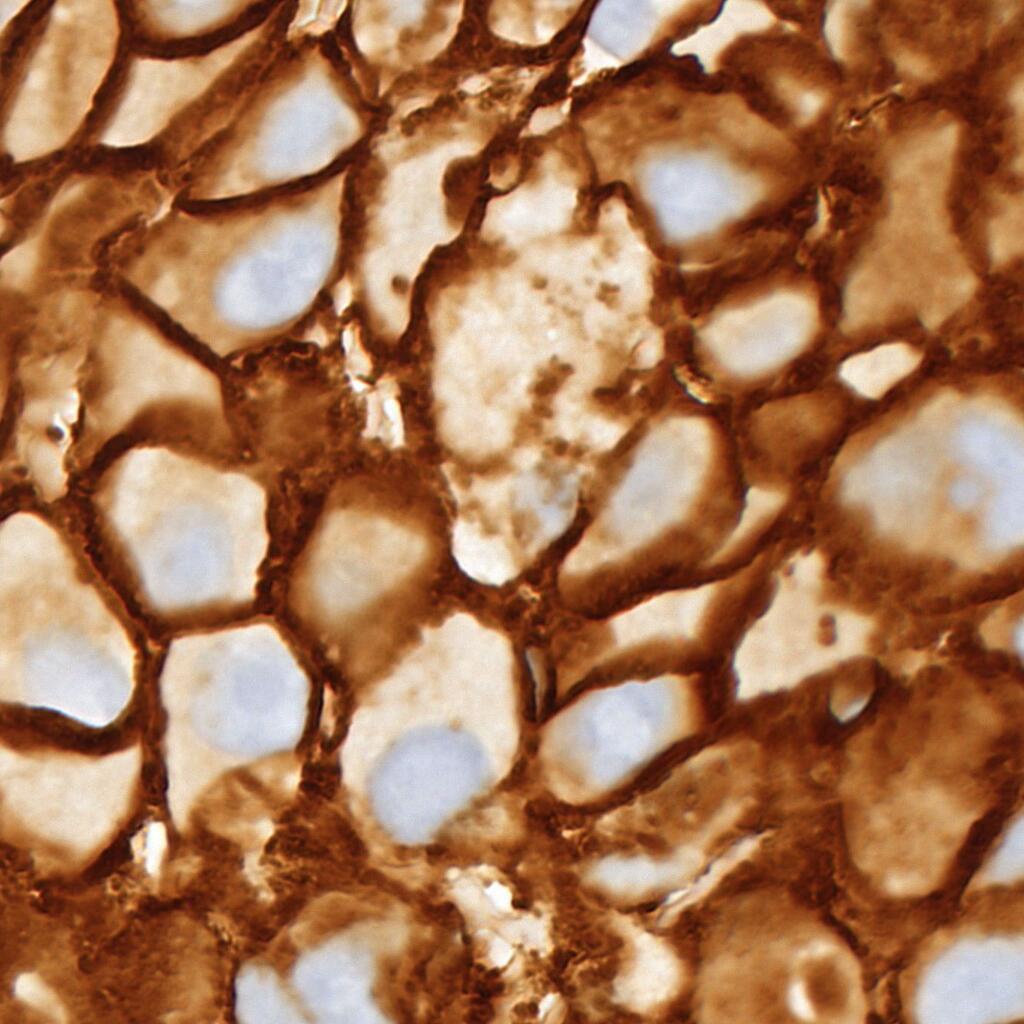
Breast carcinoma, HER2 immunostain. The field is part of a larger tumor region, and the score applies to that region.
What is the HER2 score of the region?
Region's HER2 IHC score: 3+ (positive).